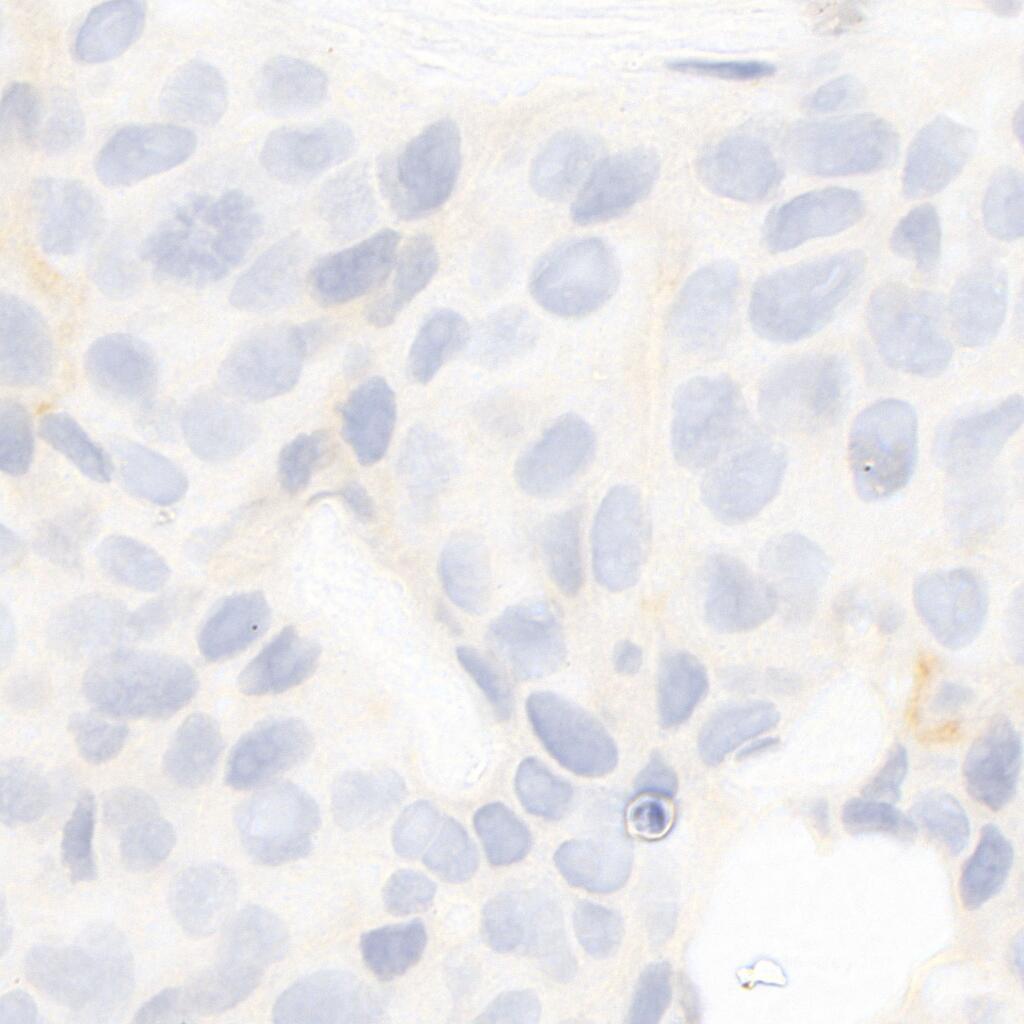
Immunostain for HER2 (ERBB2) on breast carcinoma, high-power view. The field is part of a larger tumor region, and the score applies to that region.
The region scores 0, which is negative.